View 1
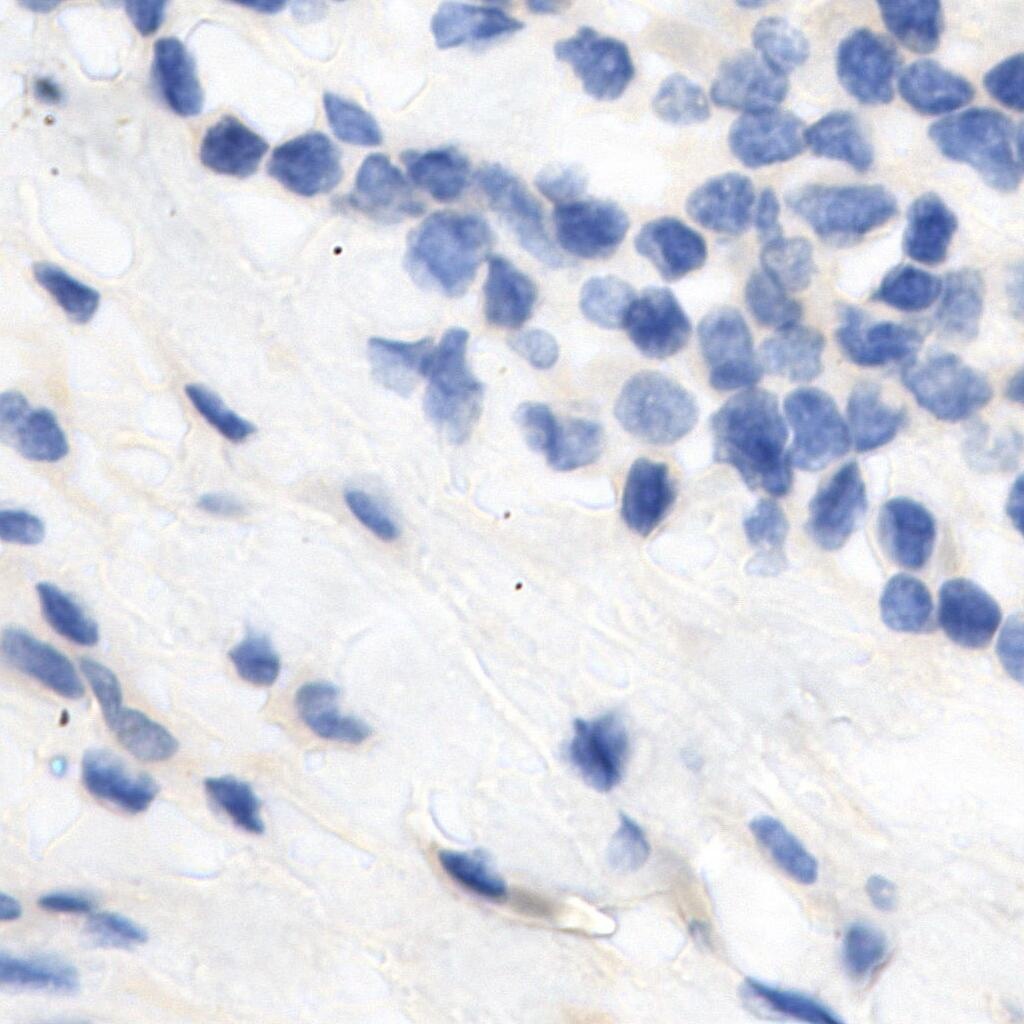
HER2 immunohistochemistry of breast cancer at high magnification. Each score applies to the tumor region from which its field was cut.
IHC score of the tumor region: 0, negative.
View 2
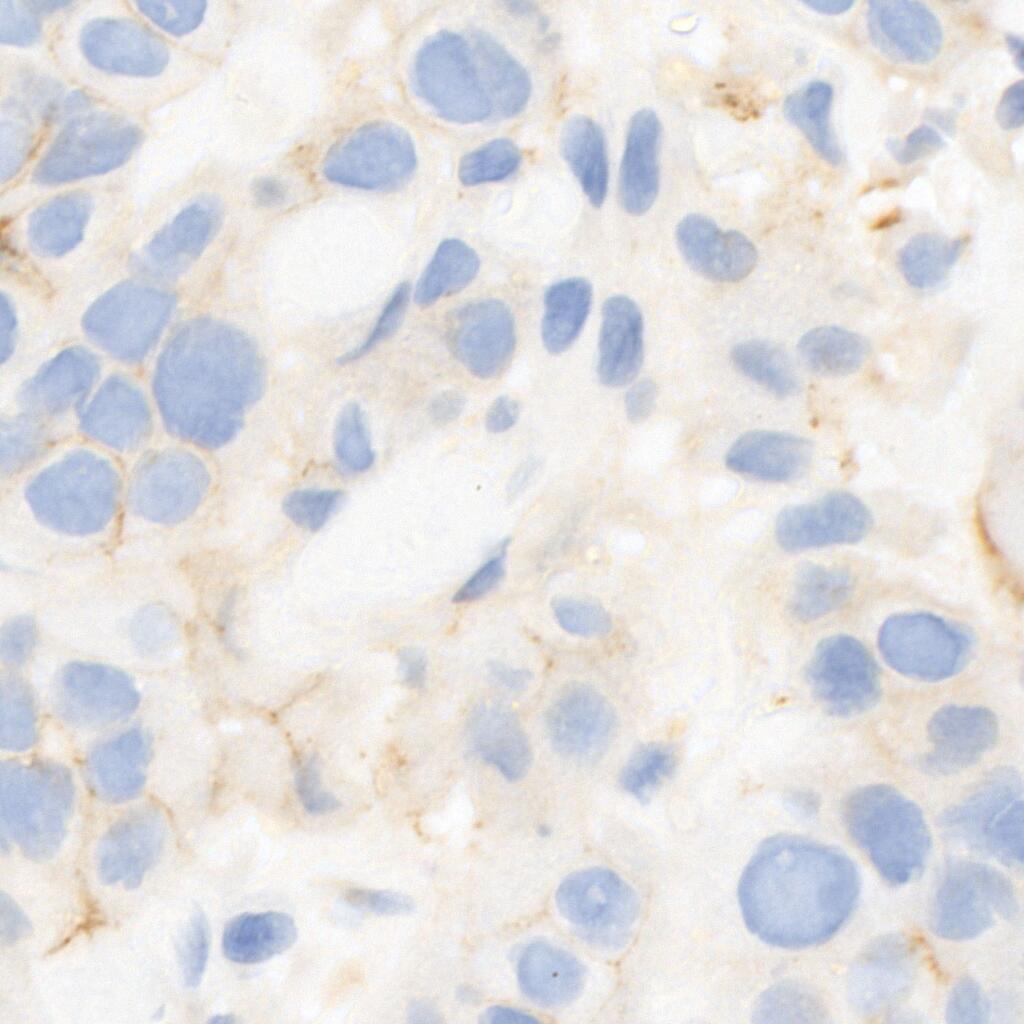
The region scores 1+, which is negative.